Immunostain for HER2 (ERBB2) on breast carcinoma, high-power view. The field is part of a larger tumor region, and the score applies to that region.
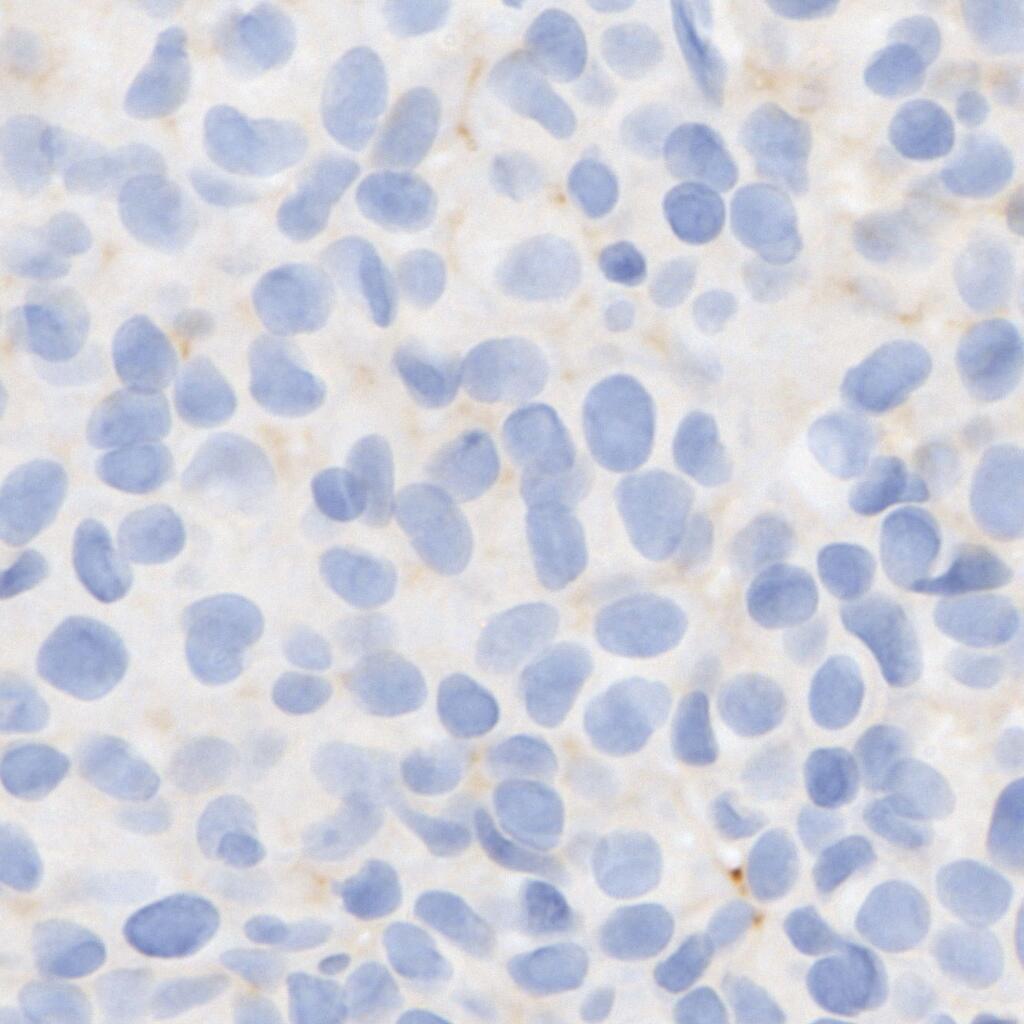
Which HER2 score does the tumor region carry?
The region scores 0, which is negative.